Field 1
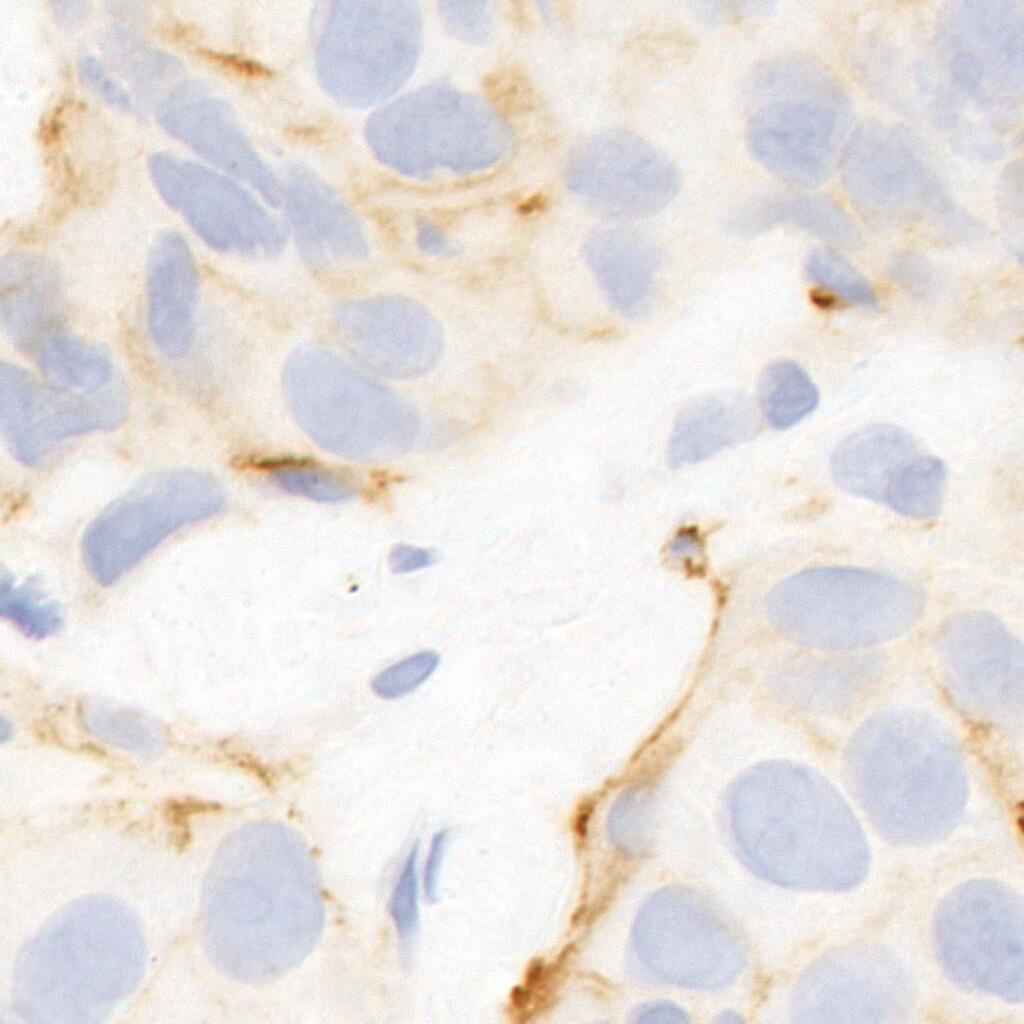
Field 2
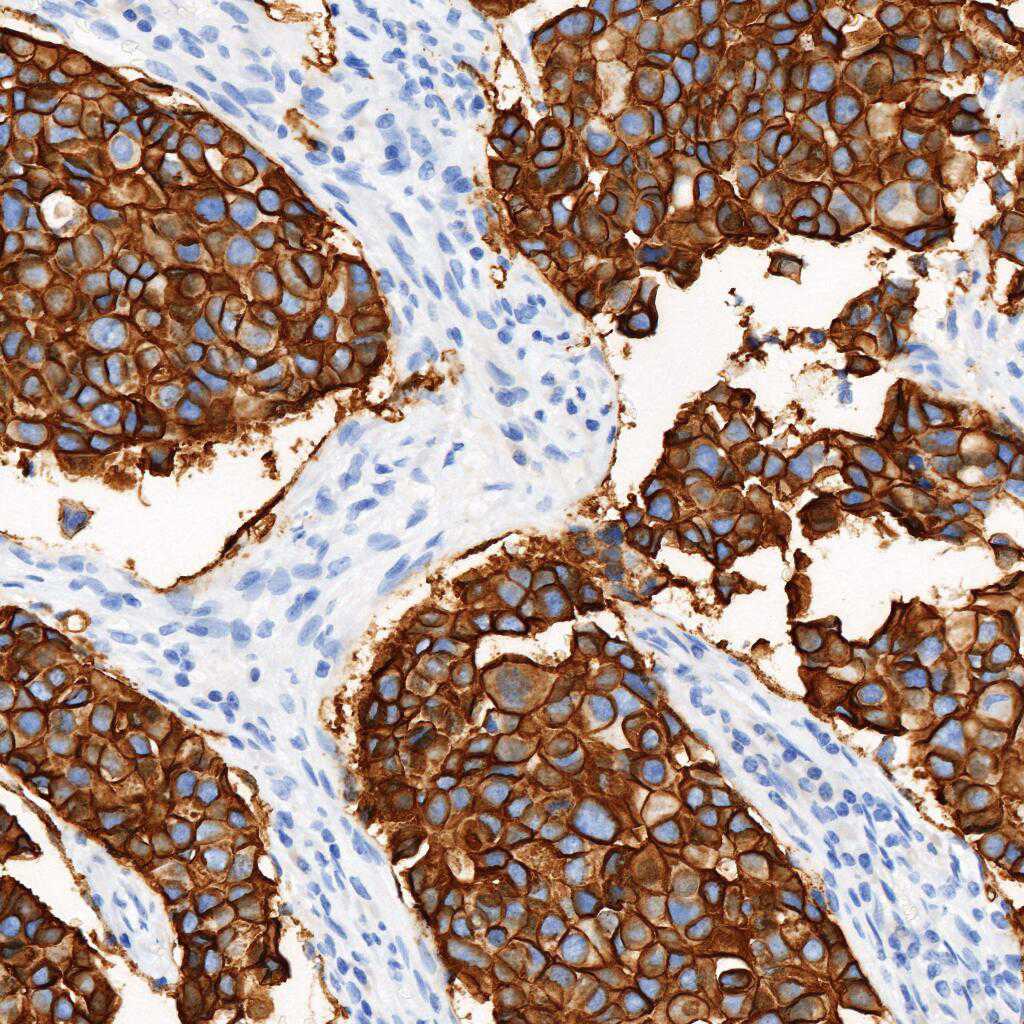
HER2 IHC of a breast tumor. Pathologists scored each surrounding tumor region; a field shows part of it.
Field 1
Region's HER2 IHC score: 1+ (negative).
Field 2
Region's HER2 IHC score: 3+, positive.